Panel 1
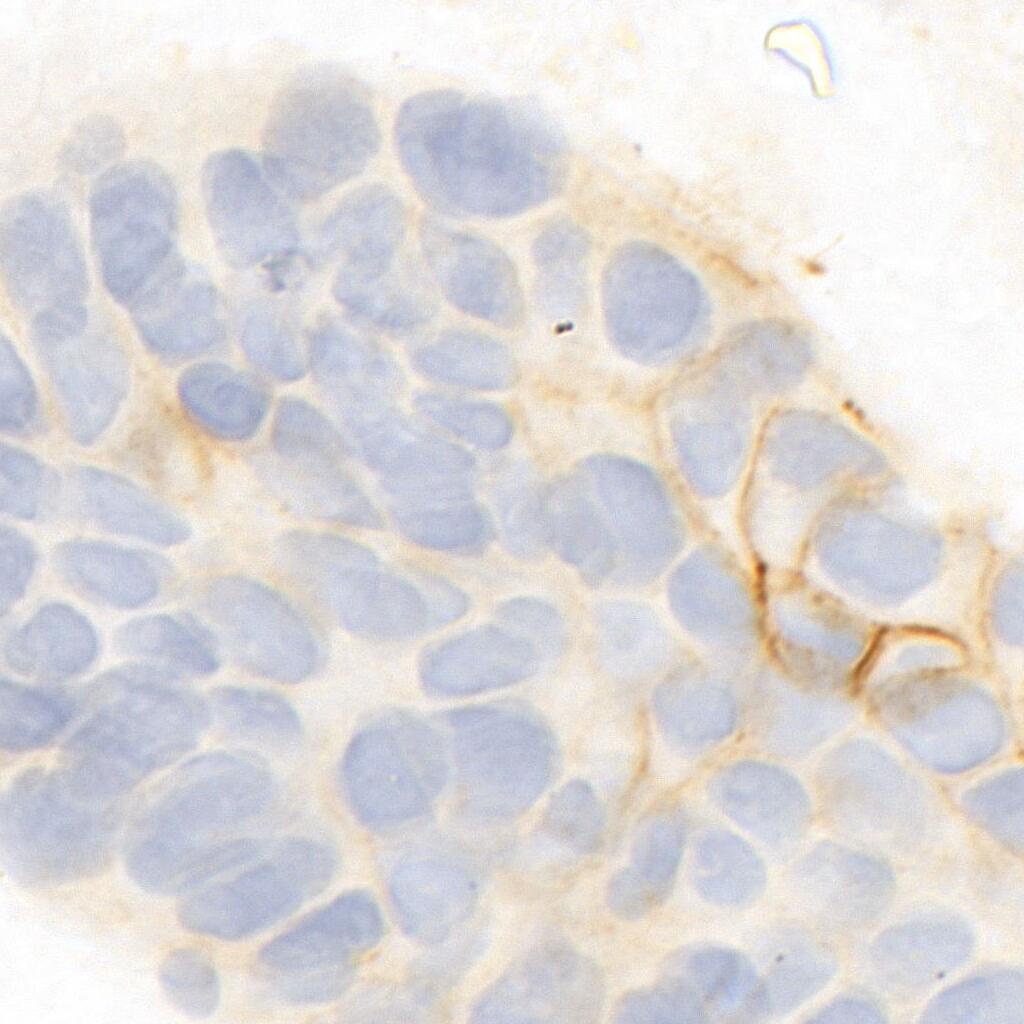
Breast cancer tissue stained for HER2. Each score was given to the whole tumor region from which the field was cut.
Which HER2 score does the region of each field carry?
Region's HER2 IHC score: 1+, negative. One field does not decide a patient's score, which is read over all tumor cells in the specimen.
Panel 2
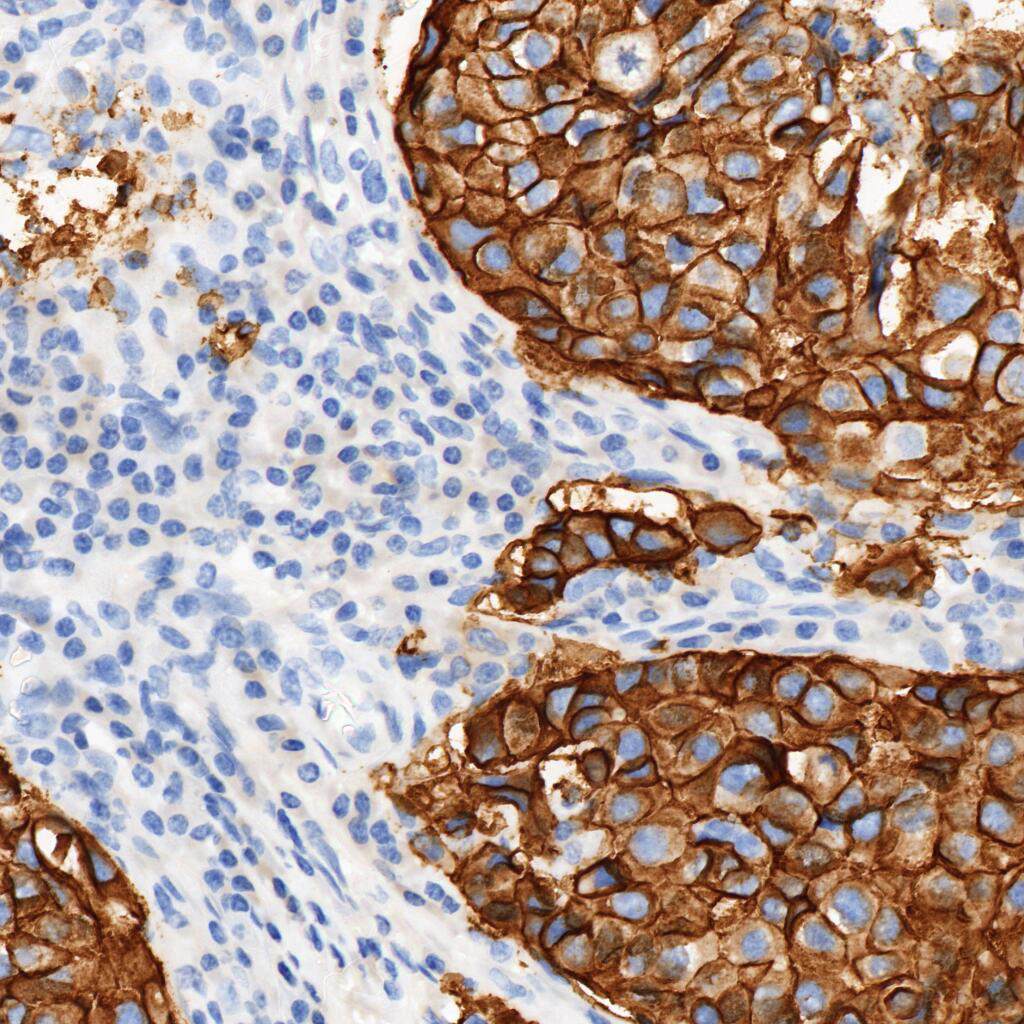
The region scores 3+, a score defined as strong, complete circumferential membrane staining in more than 10% of tumor cells. The result is positive.